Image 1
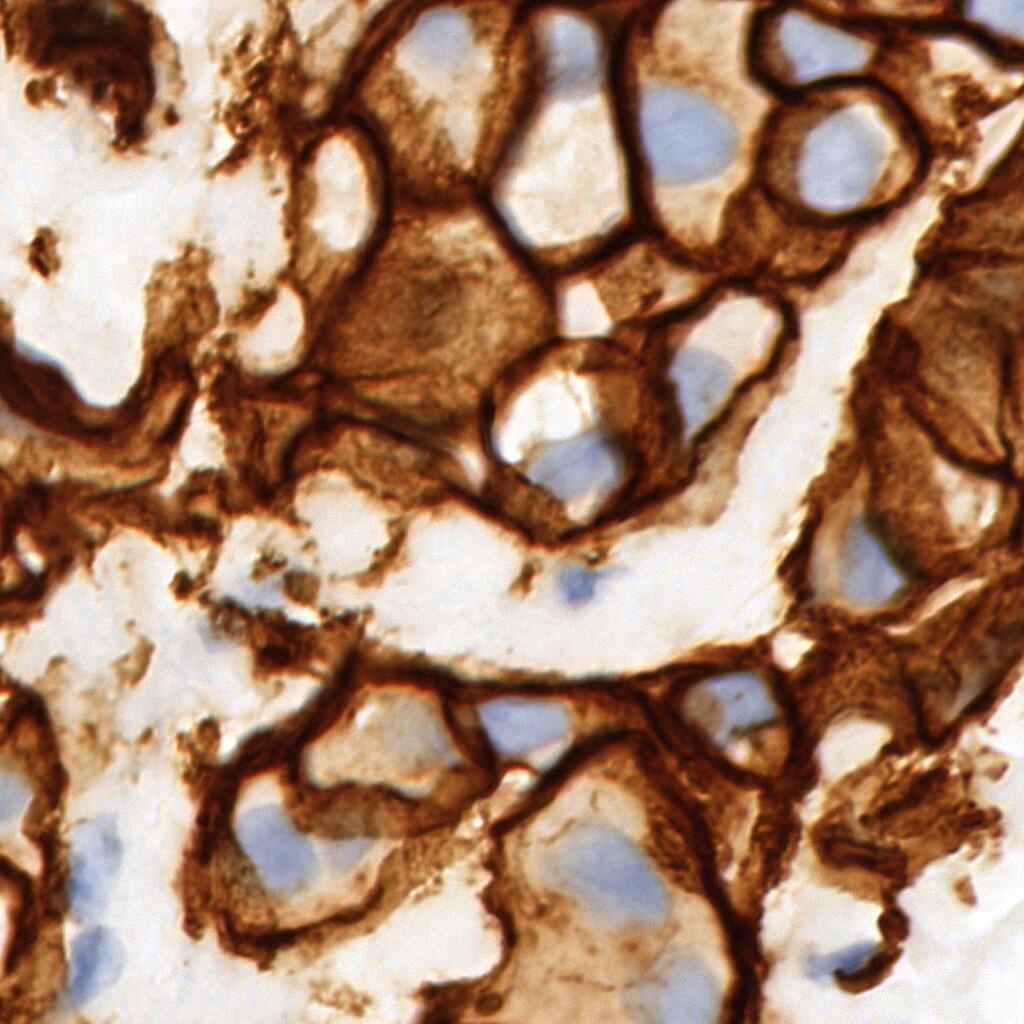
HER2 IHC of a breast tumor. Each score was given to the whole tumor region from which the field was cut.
IHC score of the tumor region: 3+
Interpretation: positive
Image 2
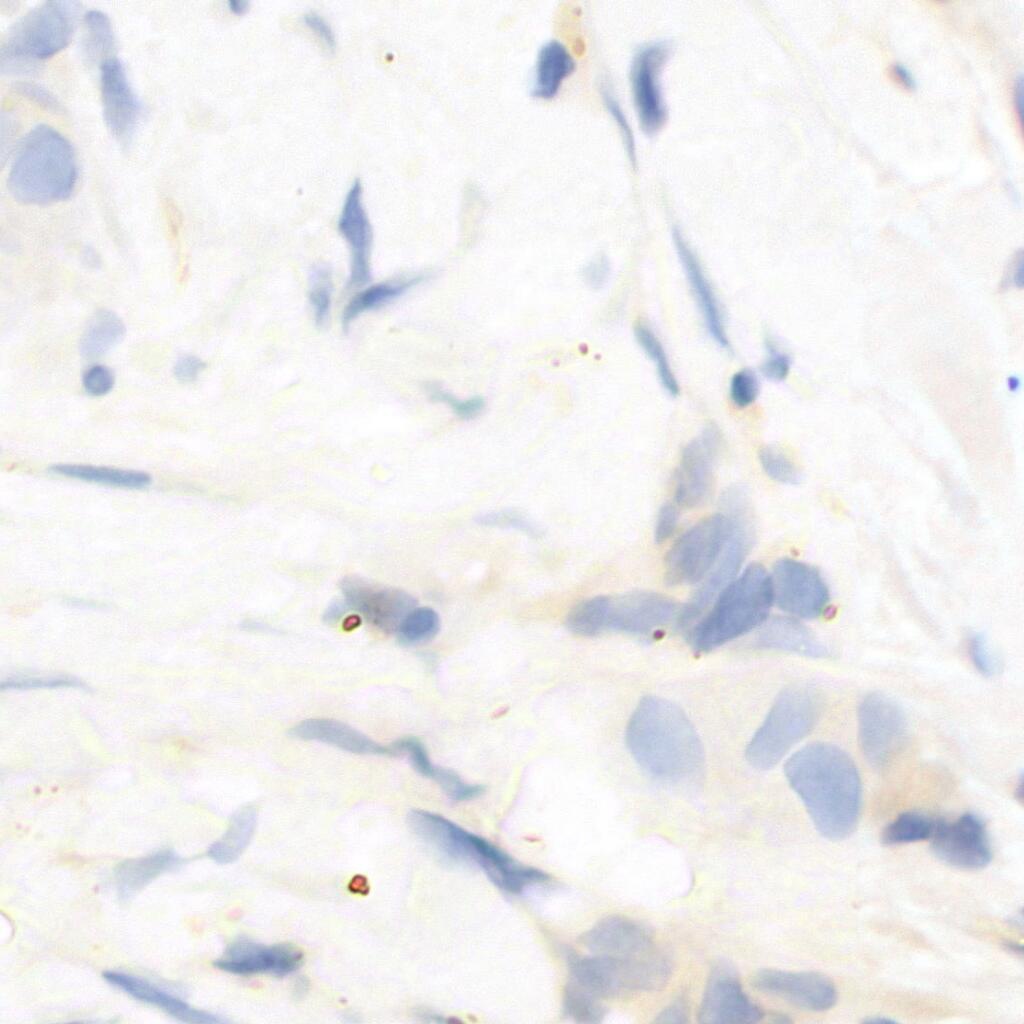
HER2 score of the region: 0
Interpretation: negative
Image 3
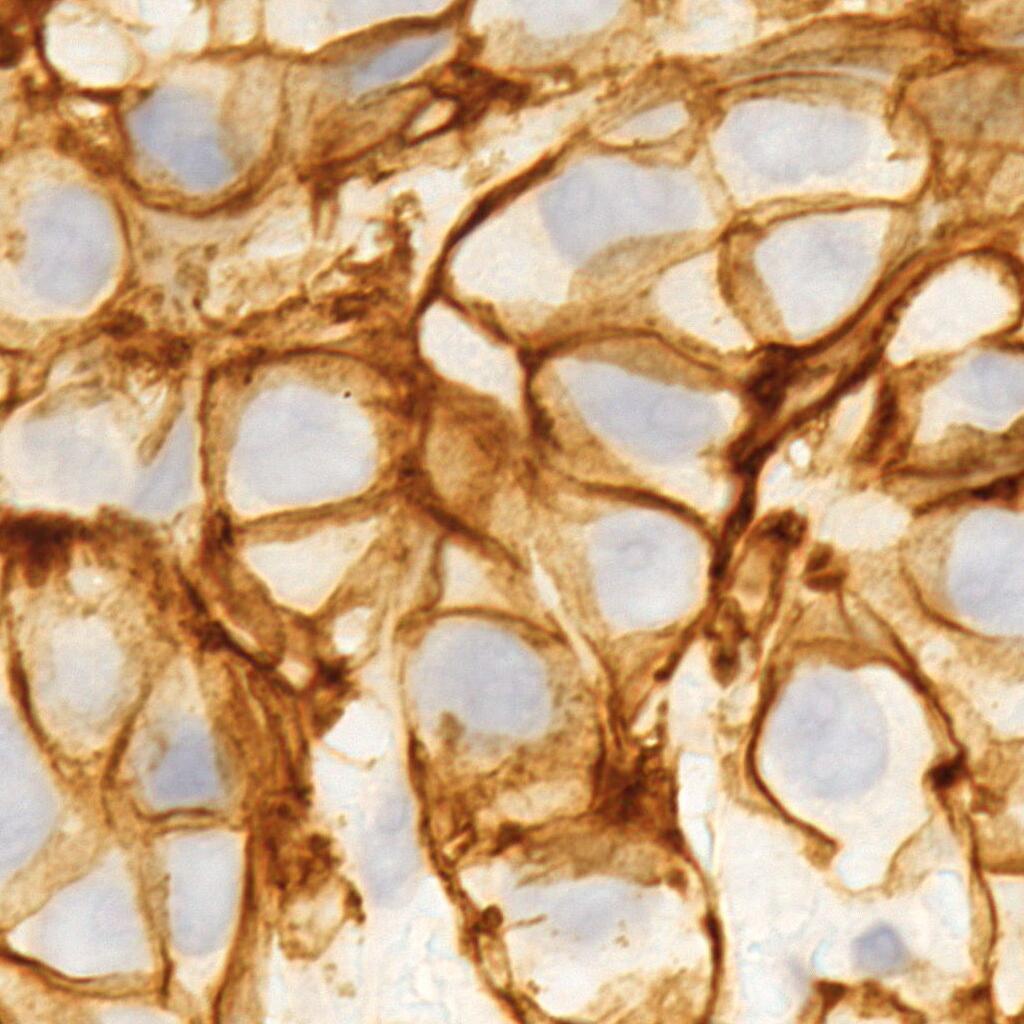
HER2 score of the region: 3+
Interpretation: positive